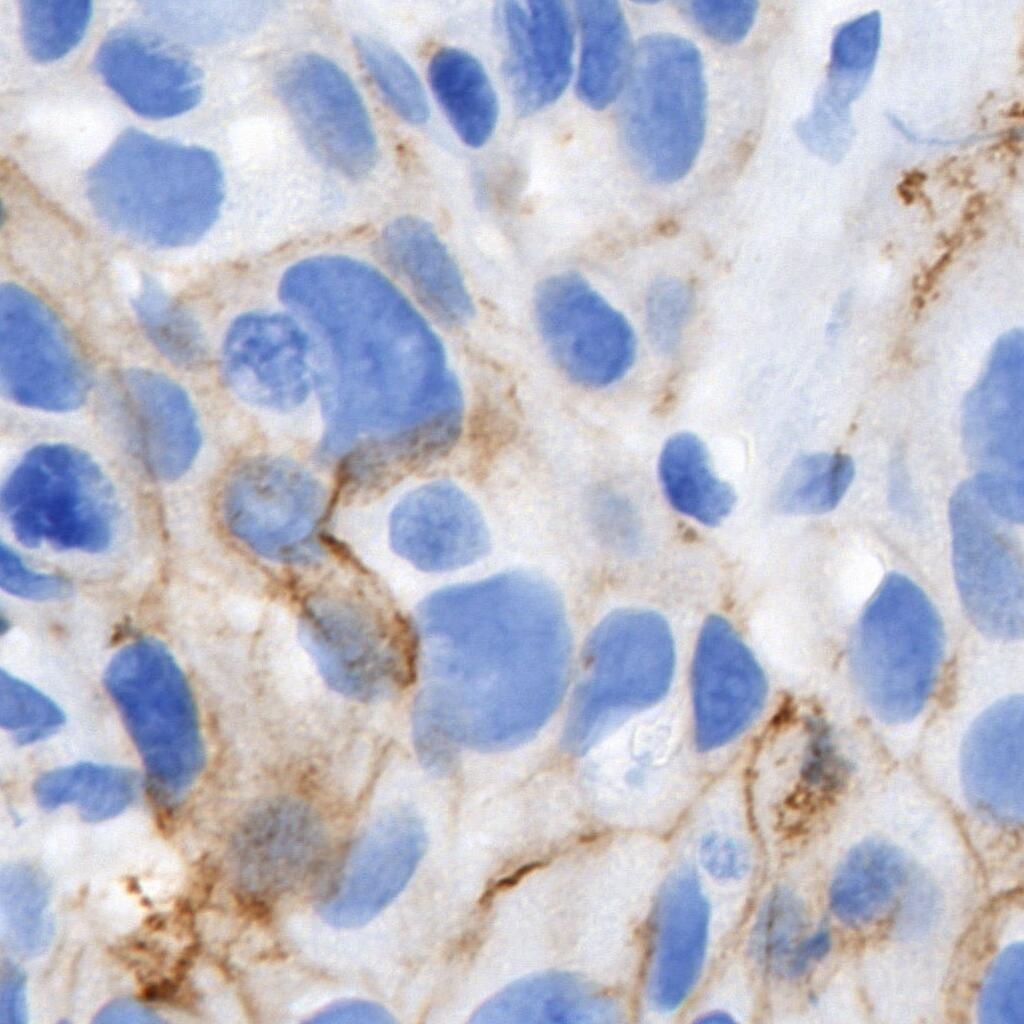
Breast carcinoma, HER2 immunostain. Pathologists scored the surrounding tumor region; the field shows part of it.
{"region_her2_score": "2+", "interpretation": "equivocal"}